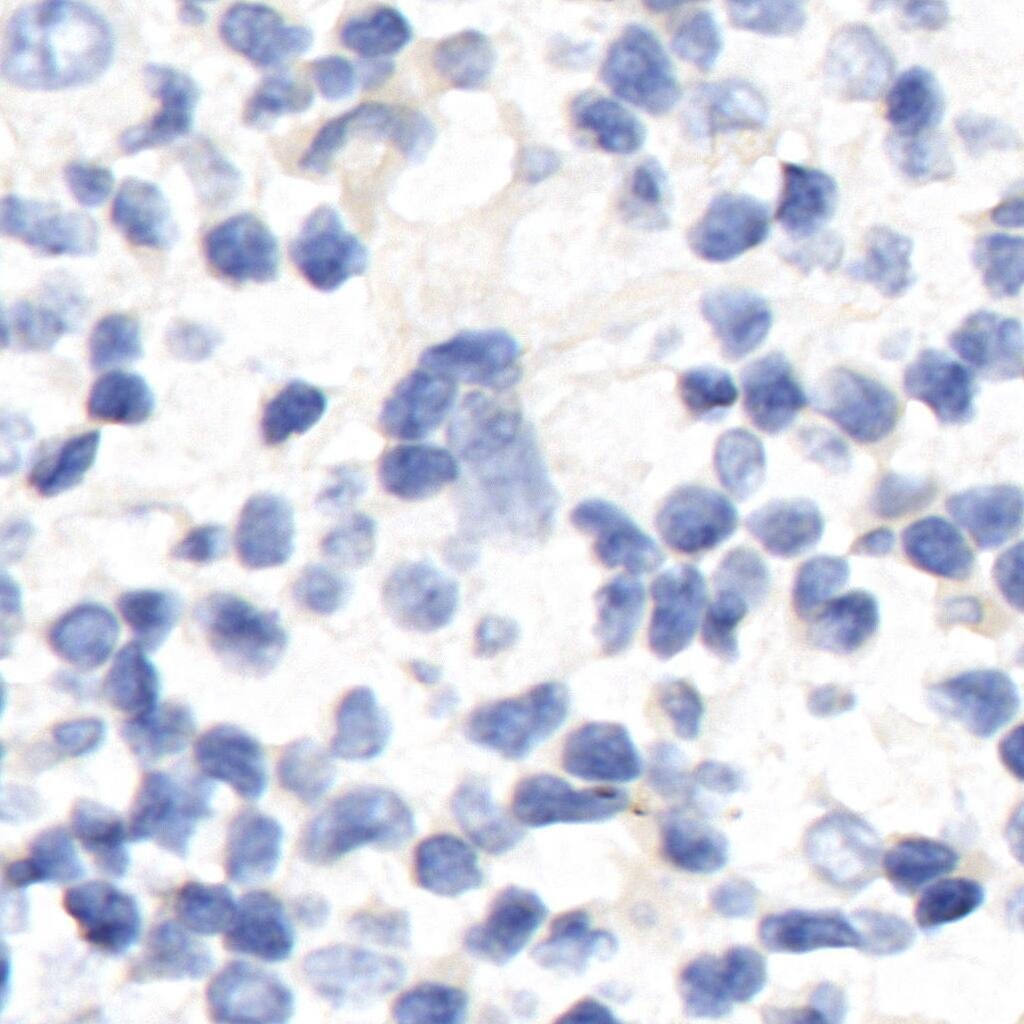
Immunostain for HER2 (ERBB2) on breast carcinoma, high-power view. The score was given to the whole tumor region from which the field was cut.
IHC score of the tumor region: 0
Interpretation: negative